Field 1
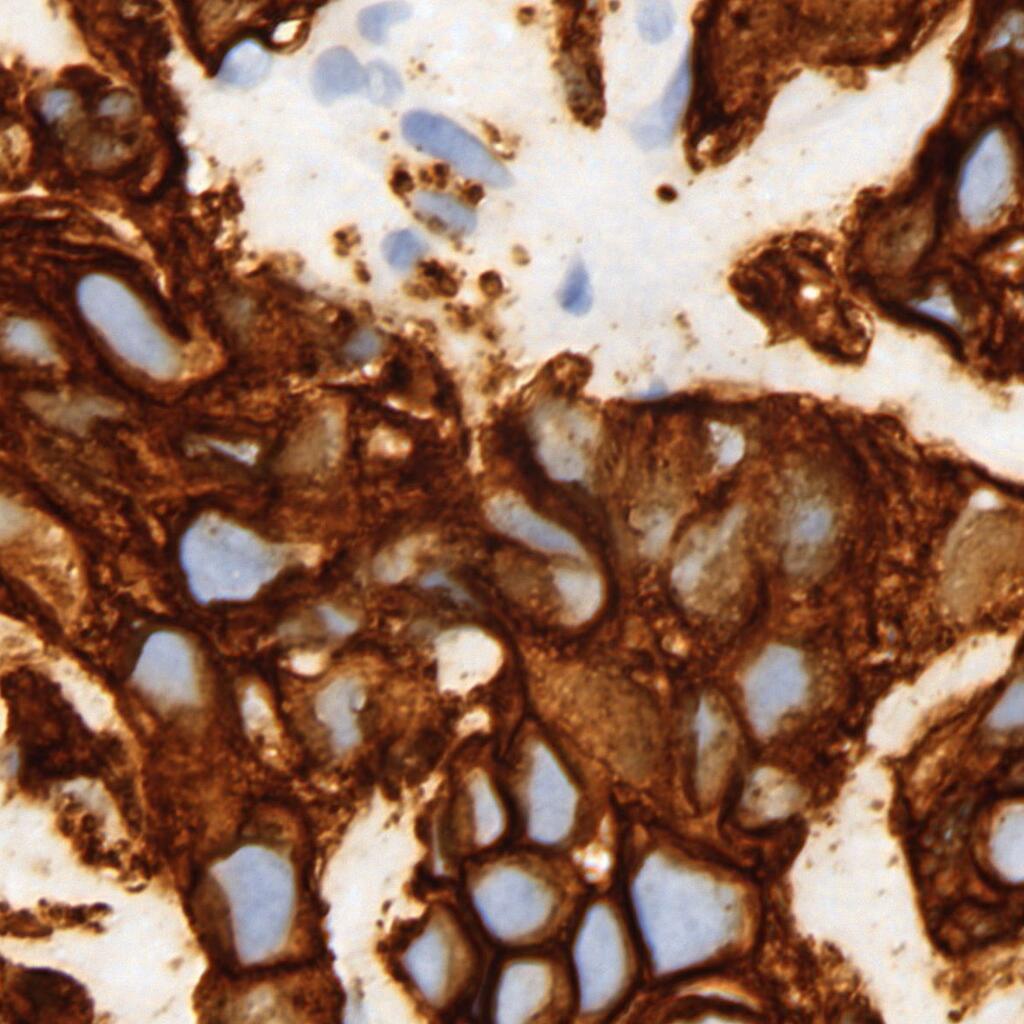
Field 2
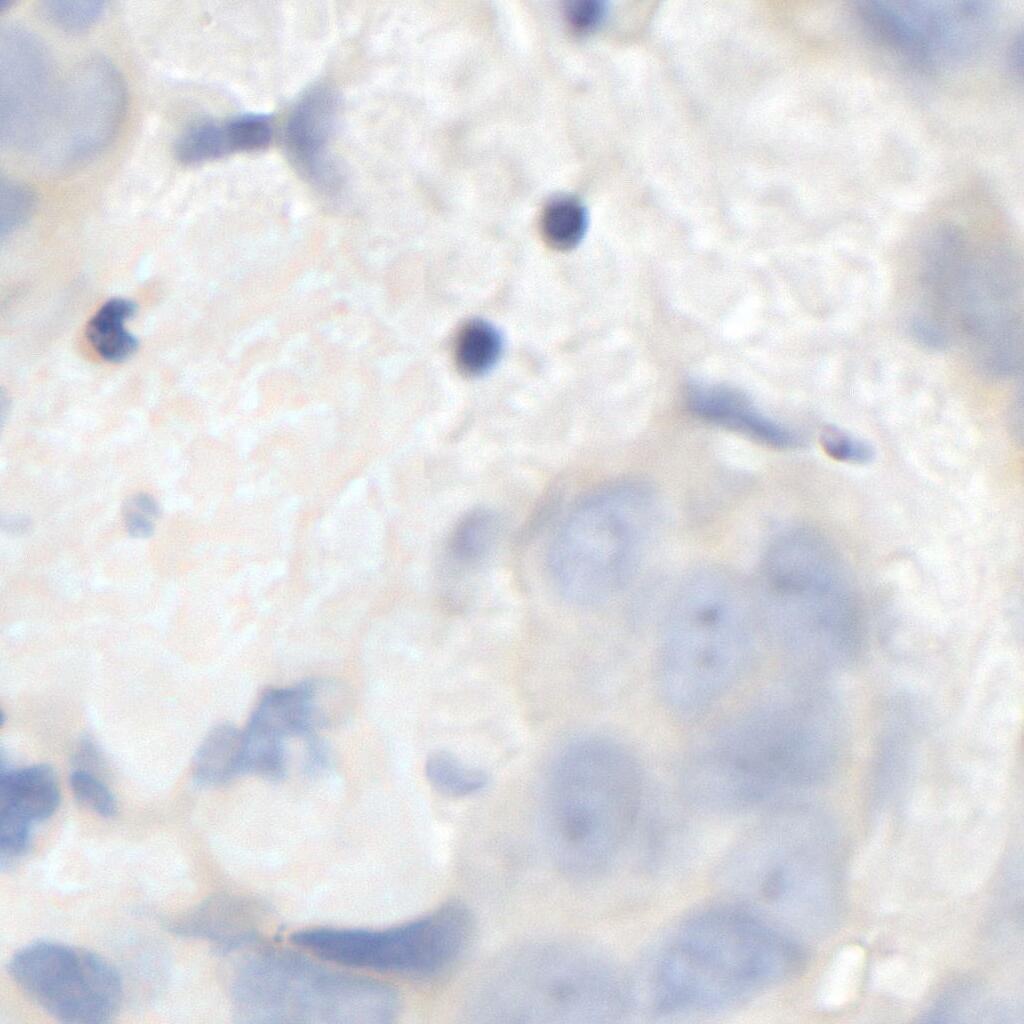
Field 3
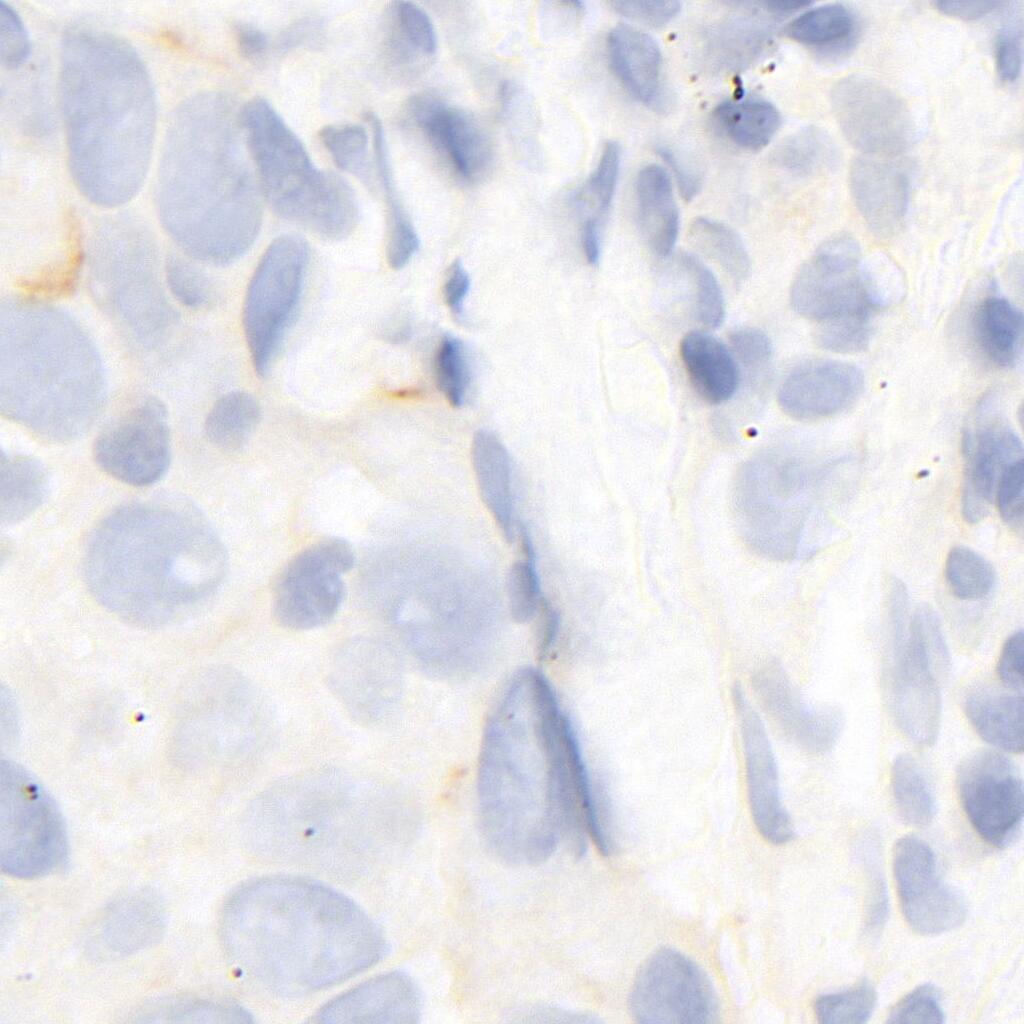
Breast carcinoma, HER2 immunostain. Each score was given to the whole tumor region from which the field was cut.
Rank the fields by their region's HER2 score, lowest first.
Field 3 (0), Field 2 (1+), Field 1 (3+).
Field 1: positive.
Field 2: negative.
Field 3: negative.